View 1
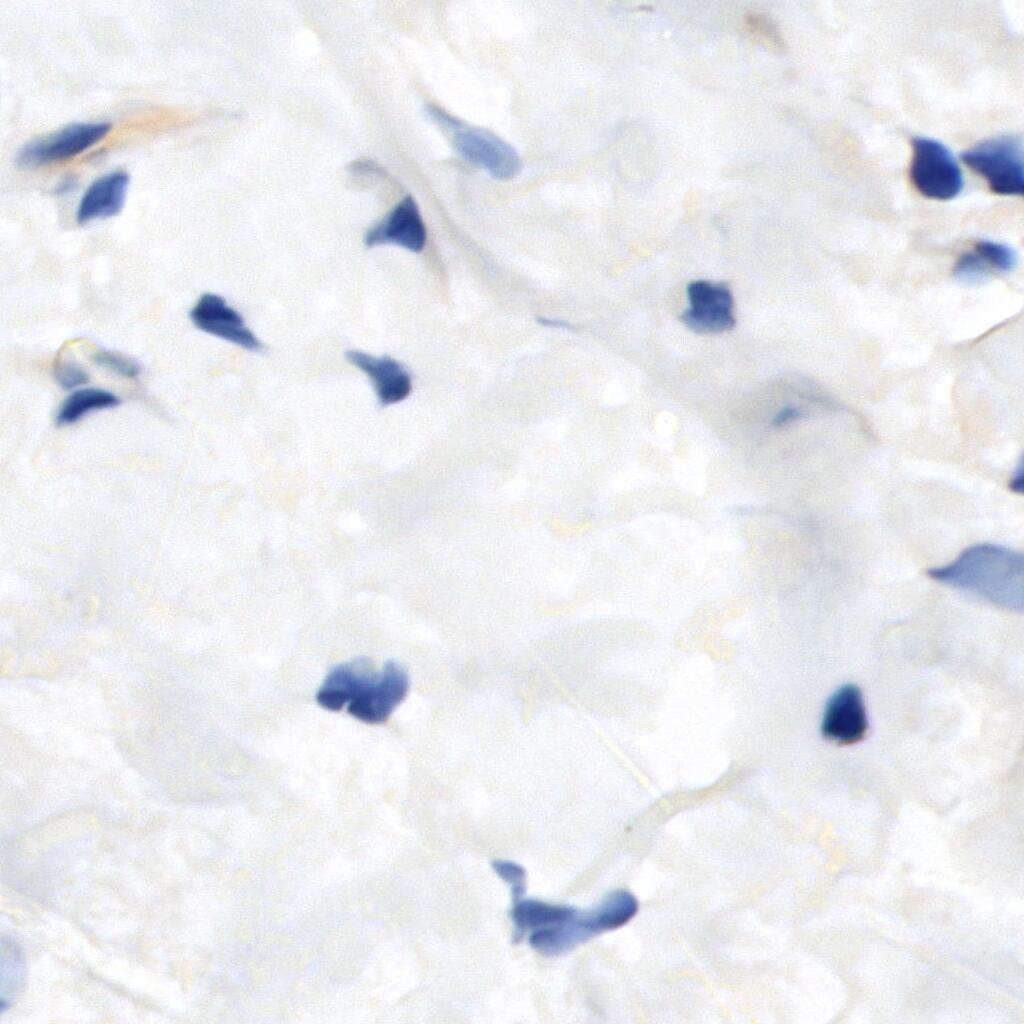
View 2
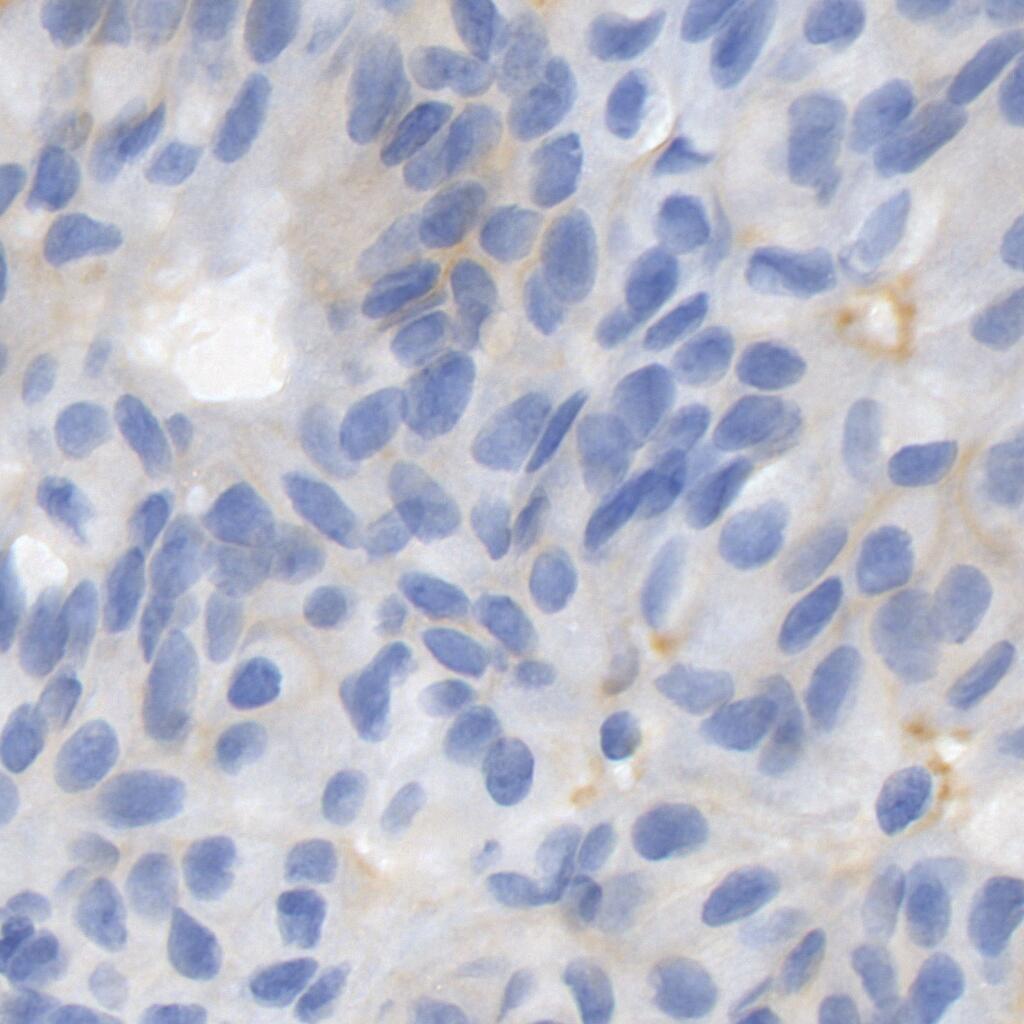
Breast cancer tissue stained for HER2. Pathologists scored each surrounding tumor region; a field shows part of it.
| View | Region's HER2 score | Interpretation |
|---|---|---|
| 1 | 0 | negative |
| 2 | 0 | negative |